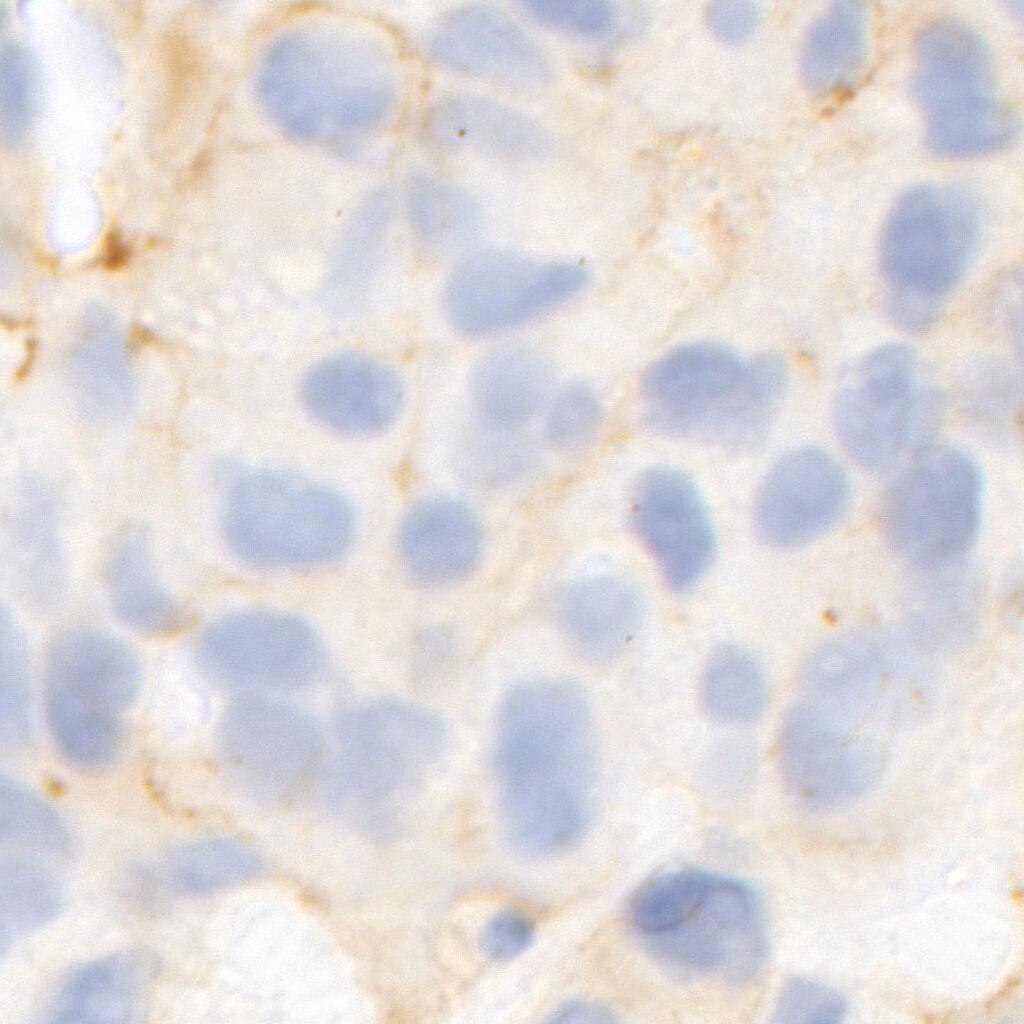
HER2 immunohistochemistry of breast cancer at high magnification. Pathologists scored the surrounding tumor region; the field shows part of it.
HER2 score of the region: 1+
Interpretation: negative